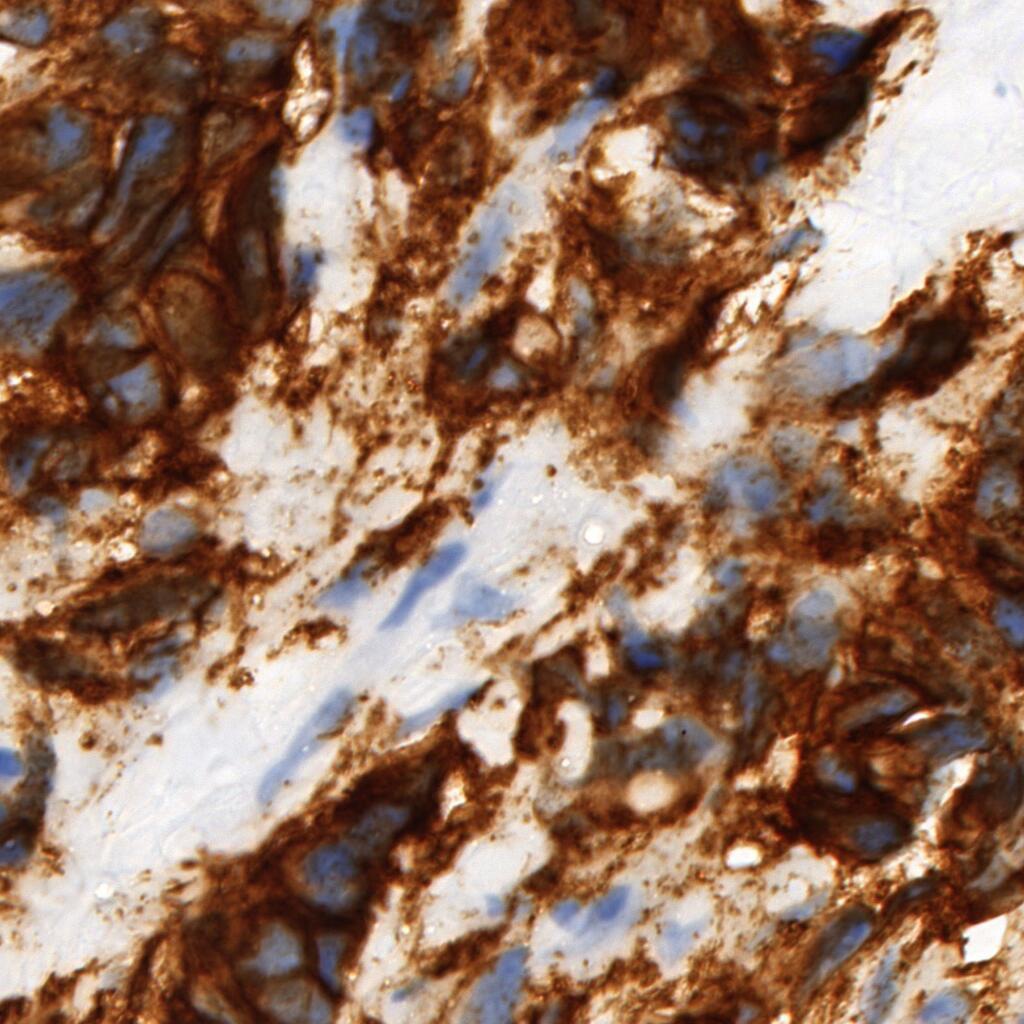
Immunostain for HER2 (ERBB2) on breast carcinoma, high-power view.
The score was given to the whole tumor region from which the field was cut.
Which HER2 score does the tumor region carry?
Region's HER2 IHC score: 3+, positive. This score means intense, complete circumferential membrane staining in over 10% of tumor cells.